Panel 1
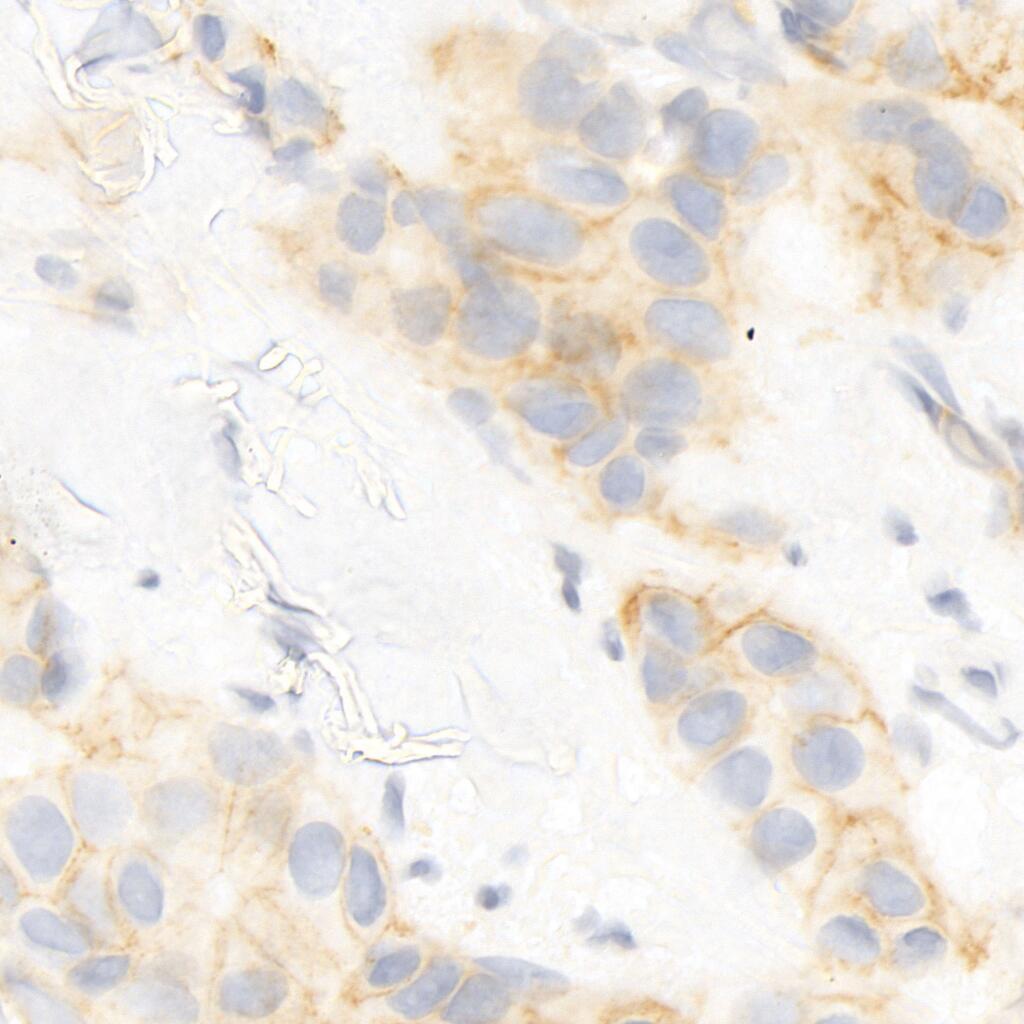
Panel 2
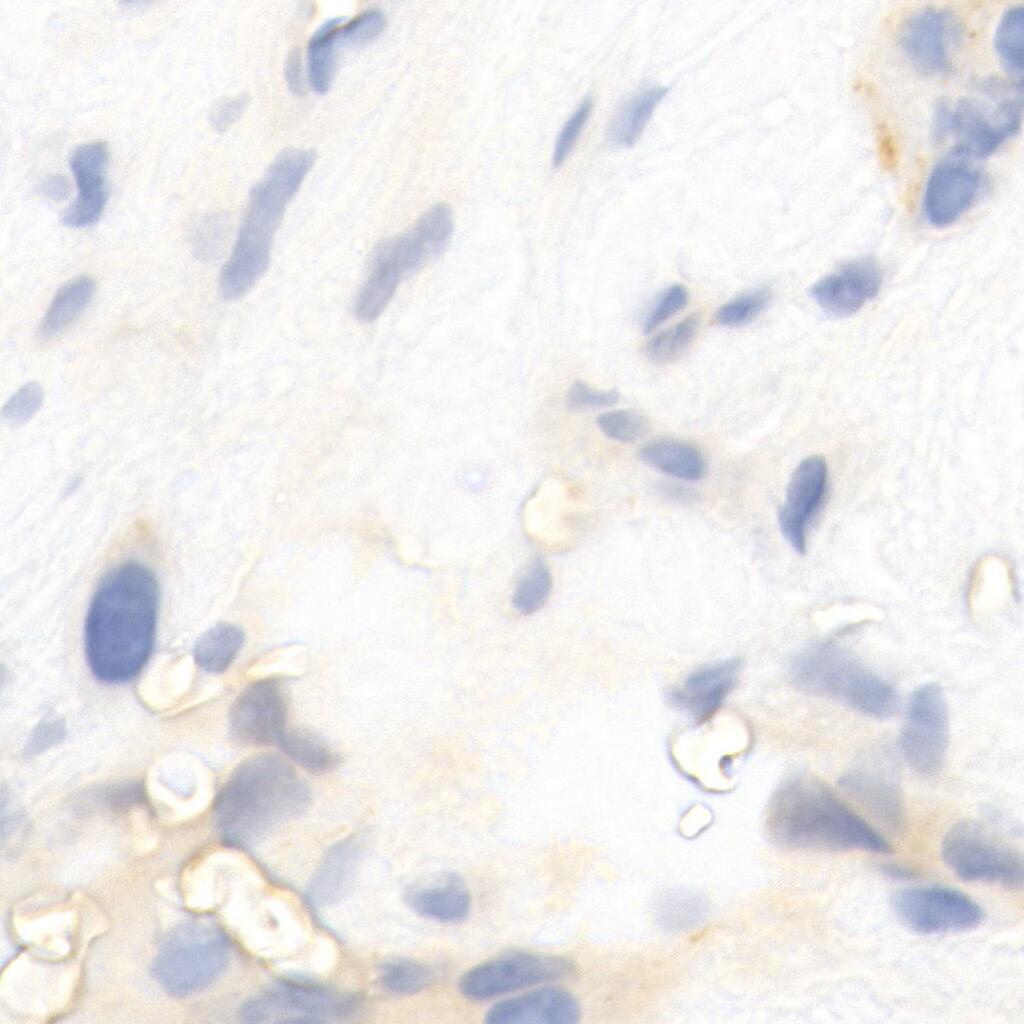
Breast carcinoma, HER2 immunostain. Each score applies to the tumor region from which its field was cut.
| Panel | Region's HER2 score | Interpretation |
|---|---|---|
| 1 | 1+ | negative |
| 2 | 0 | negative |